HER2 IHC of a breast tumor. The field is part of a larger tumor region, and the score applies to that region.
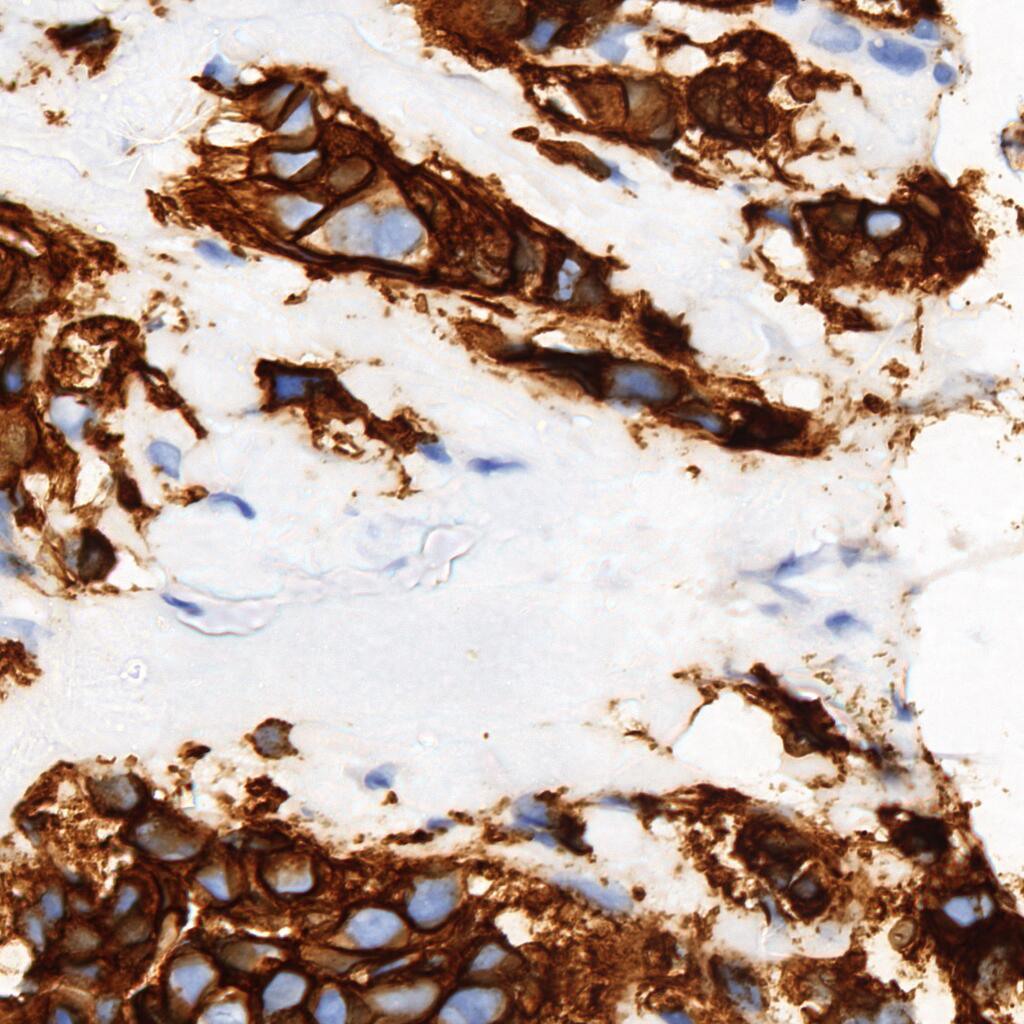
Region's HER2 IHC score: 3+
Interpretation: positive